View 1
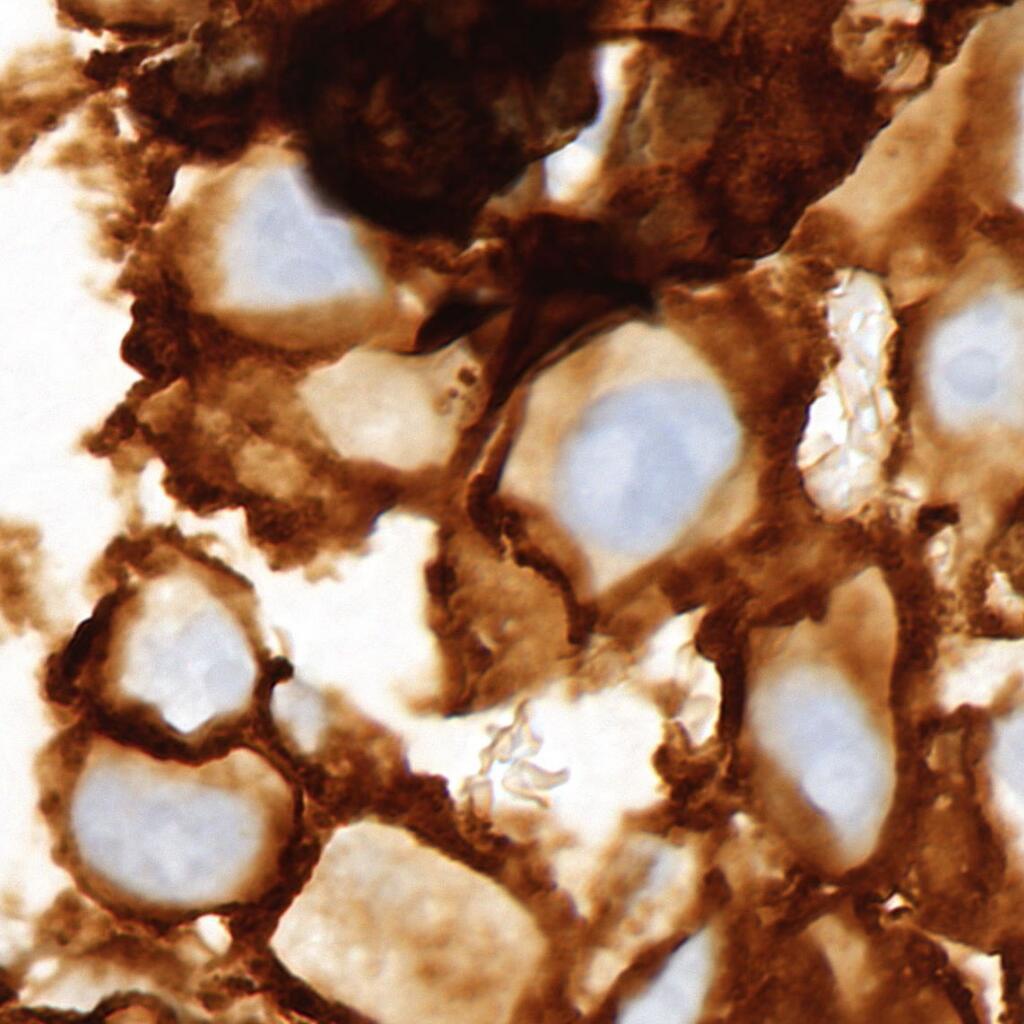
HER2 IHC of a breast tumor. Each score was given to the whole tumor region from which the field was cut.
IHC score of the tumor region: 3+
Interpretation: positive
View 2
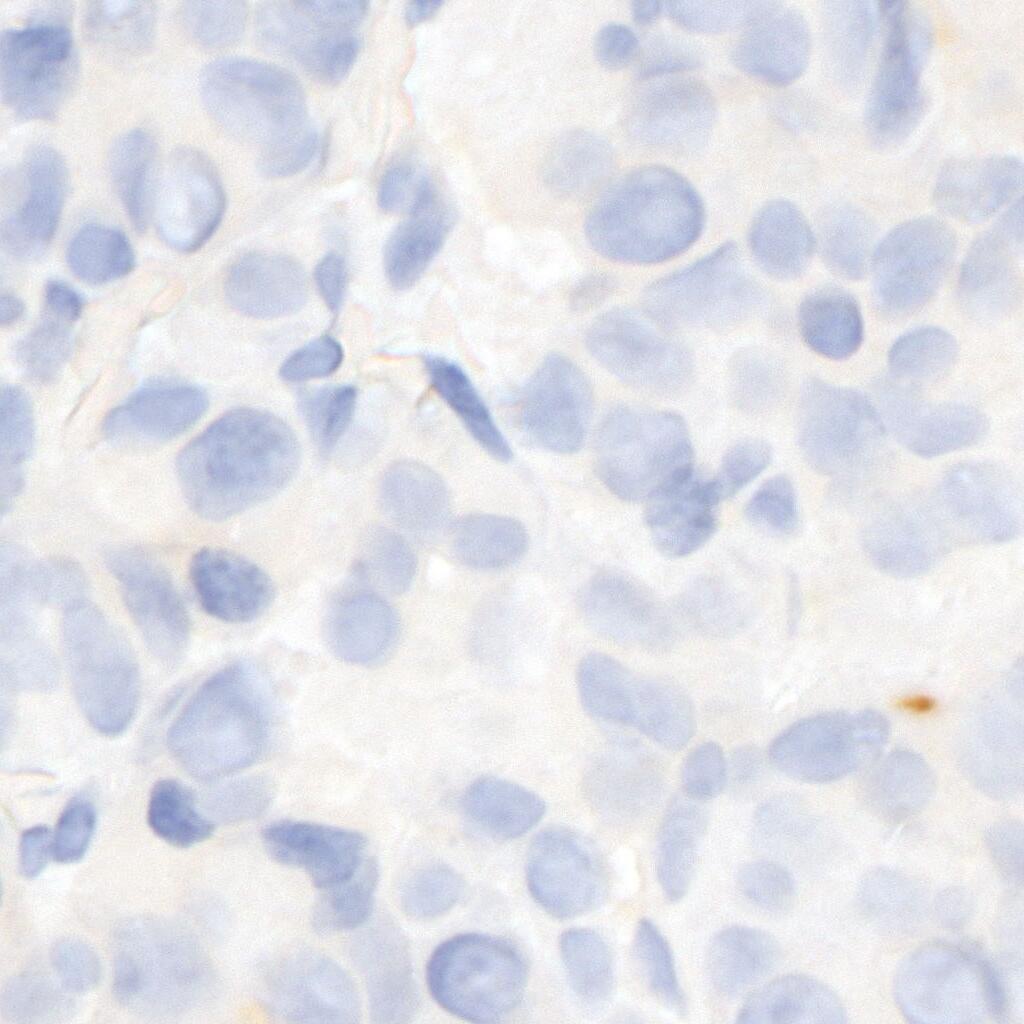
IHC score of the tumor region: 0
Interpretation: negative